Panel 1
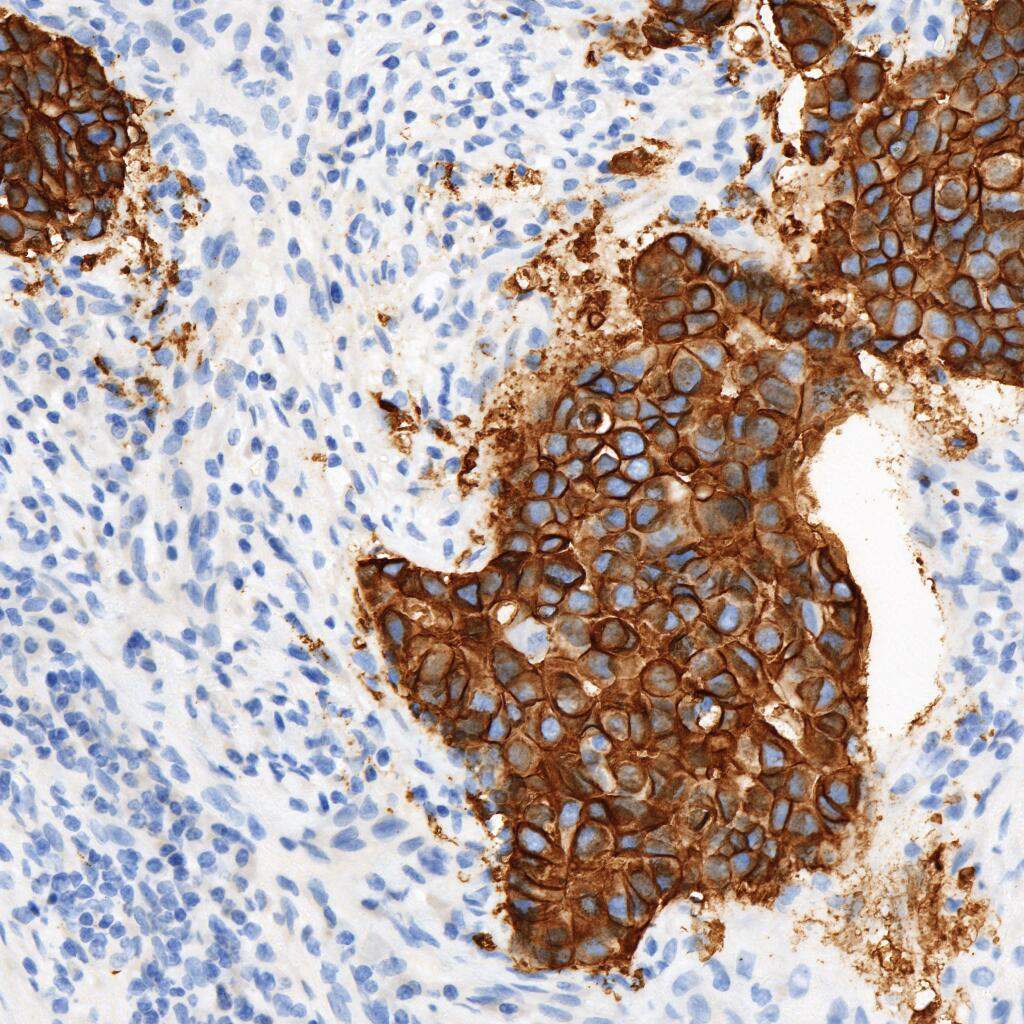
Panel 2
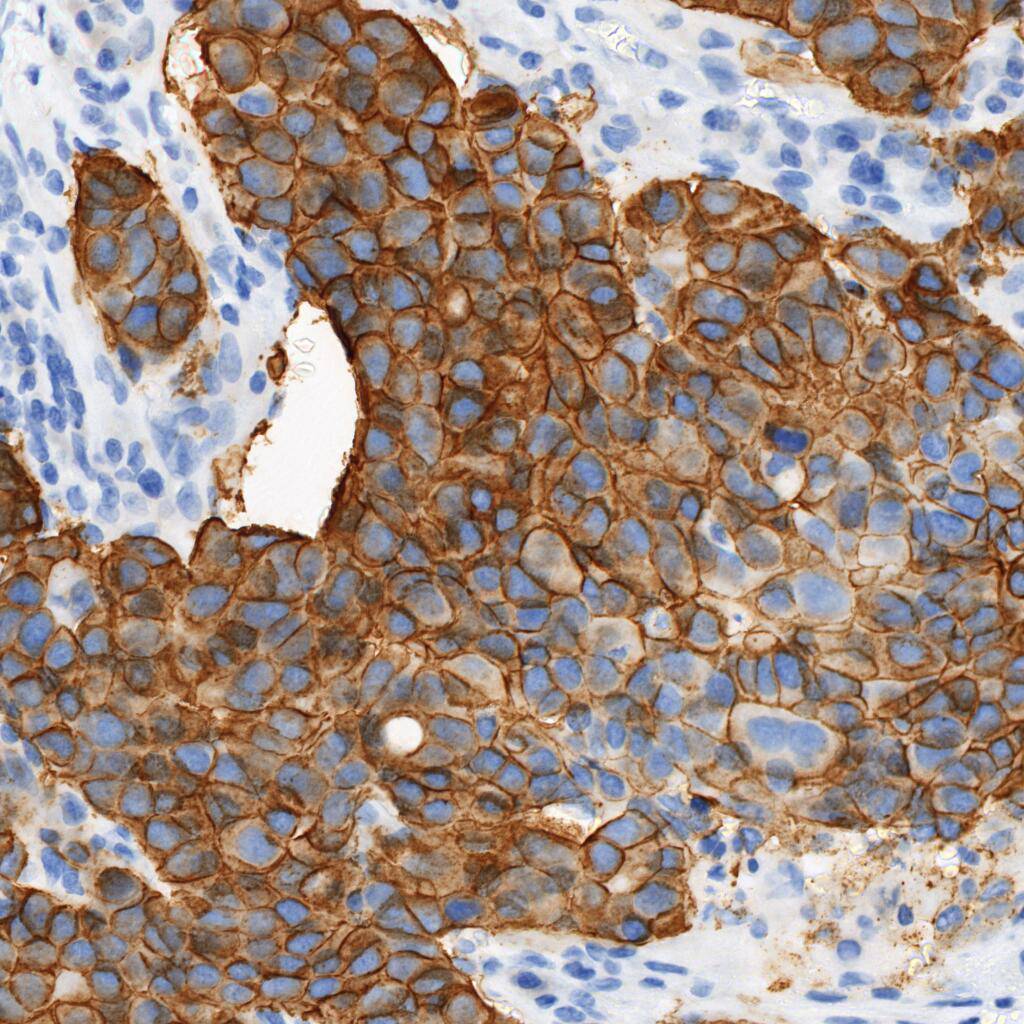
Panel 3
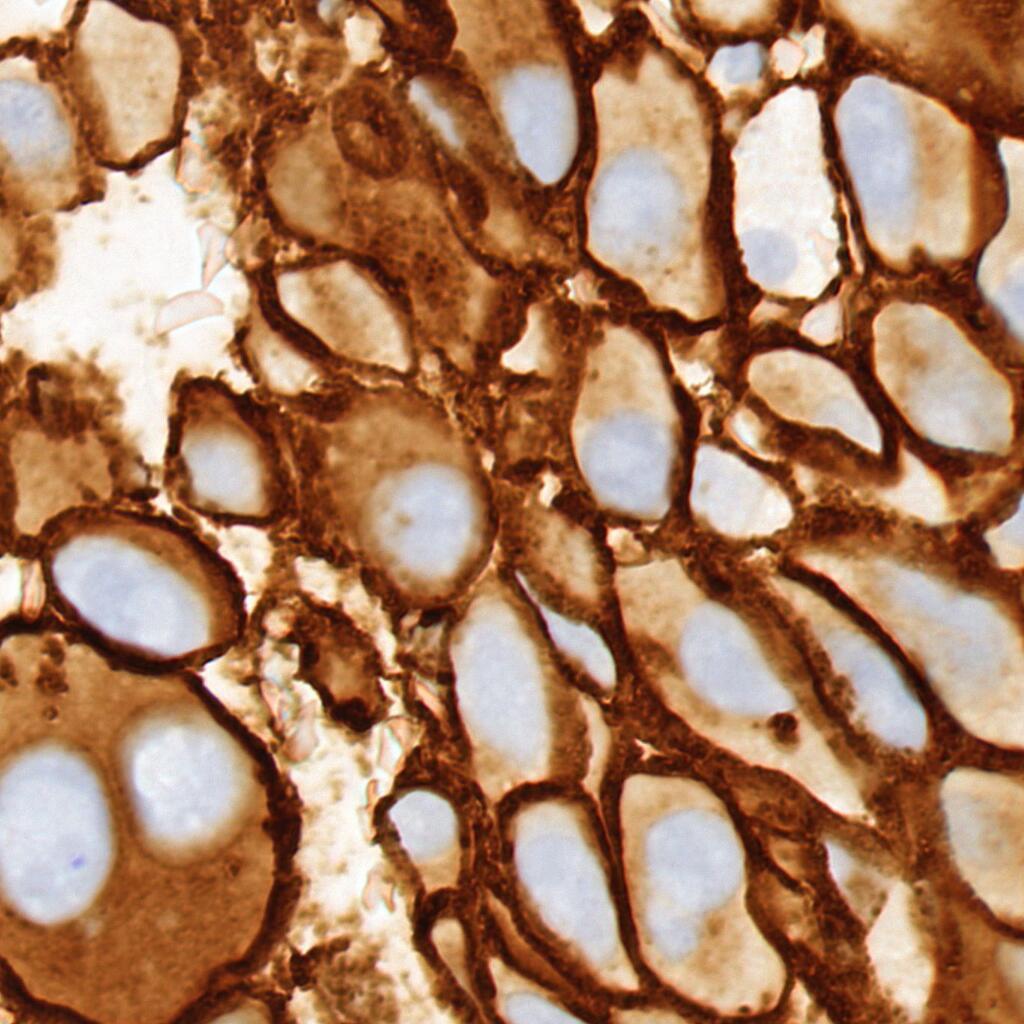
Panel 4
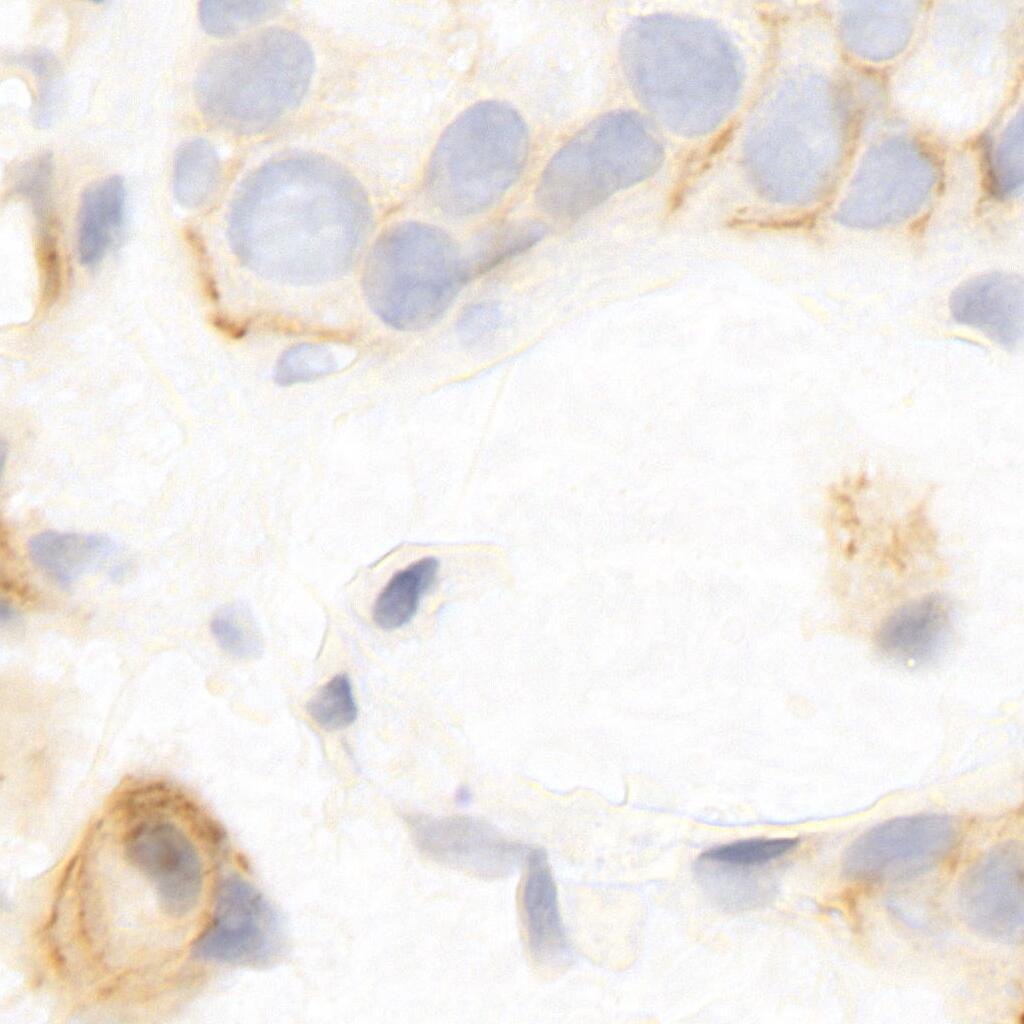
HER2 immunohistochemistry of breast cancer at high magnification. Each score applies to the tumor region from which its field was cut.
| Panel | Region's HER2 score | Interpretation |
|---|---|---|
| 1 | 3+ | positive |
| 2 | 3+ | positive |
| 3 | 3+ | positive |
| 4 | 1+ | negative |